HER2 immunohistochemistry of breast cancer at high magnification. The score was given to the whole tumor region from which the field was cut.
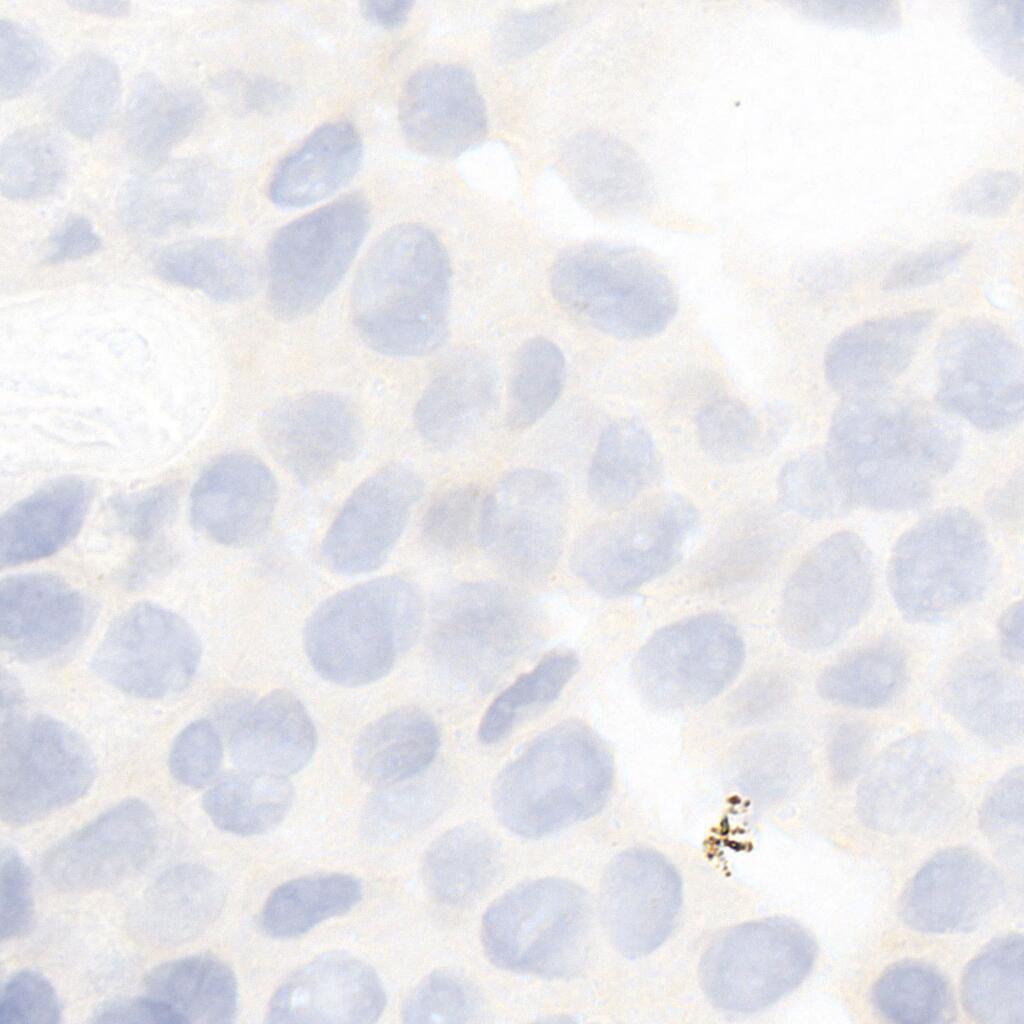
IHC score of the tumor region: 0
Interpretation: negative